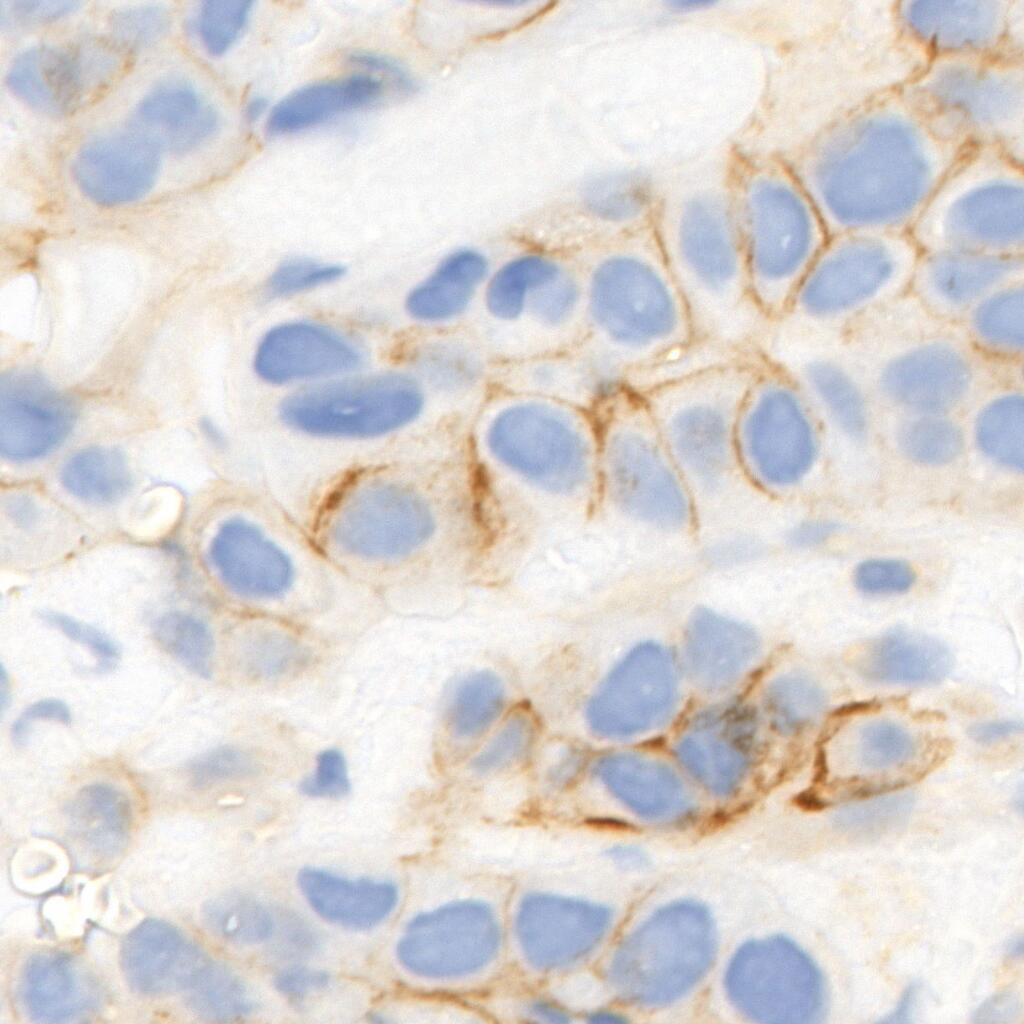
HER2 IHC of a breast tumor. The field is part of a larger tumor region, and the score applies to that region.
{"region_her2_score": "1+", "interpretation": "negative"}